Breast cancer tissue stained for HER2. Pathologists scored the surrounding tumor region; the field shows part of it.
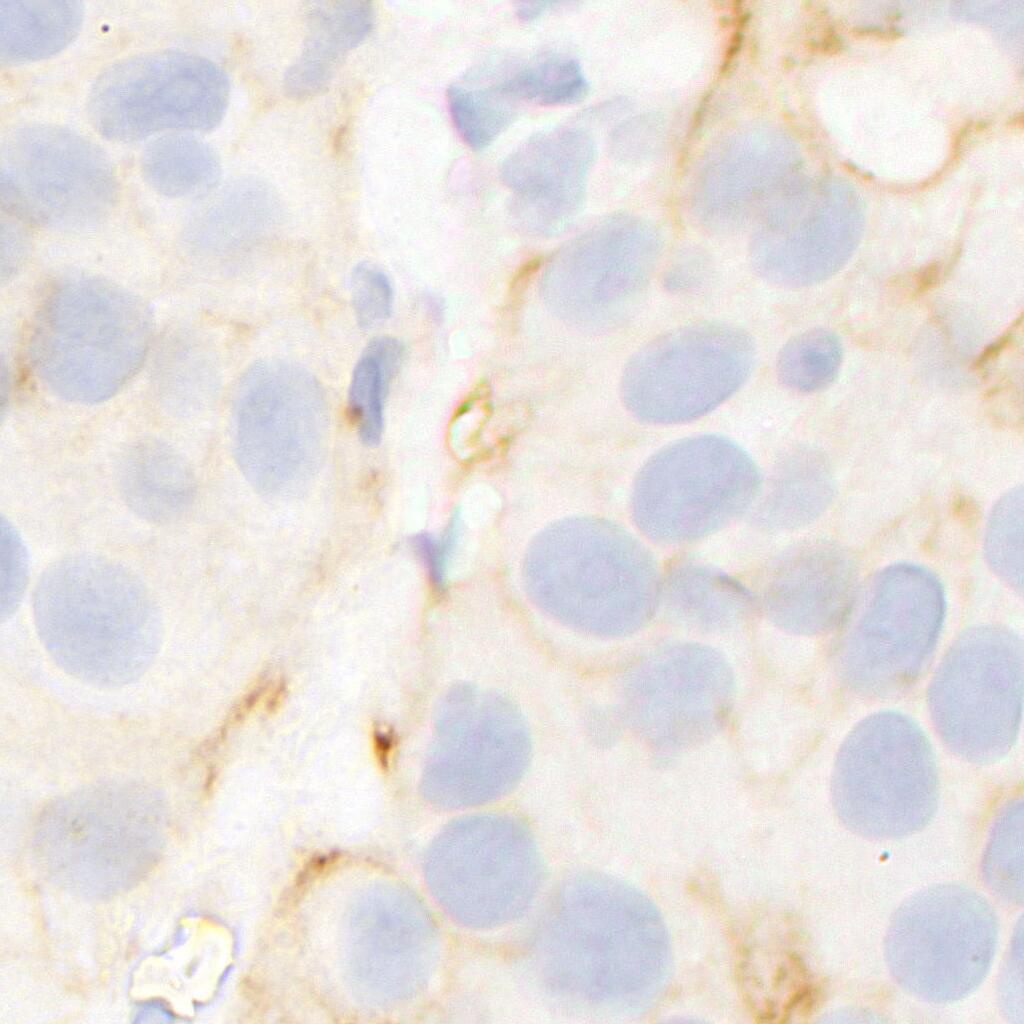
The region scores 1+, which is negative.